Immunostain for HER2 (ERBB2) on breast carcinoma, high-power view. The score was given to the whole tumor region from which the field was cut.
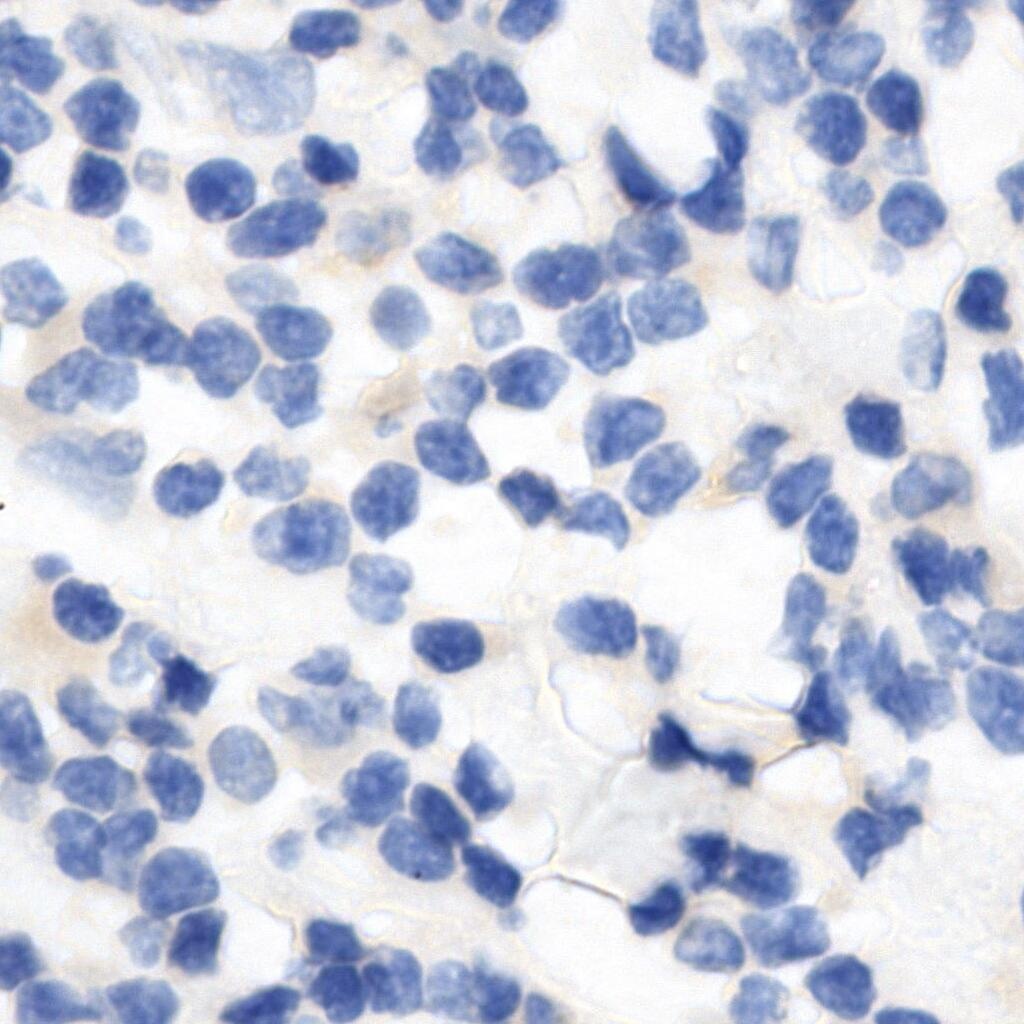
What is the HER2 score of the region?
The region scores 0, which is negative.